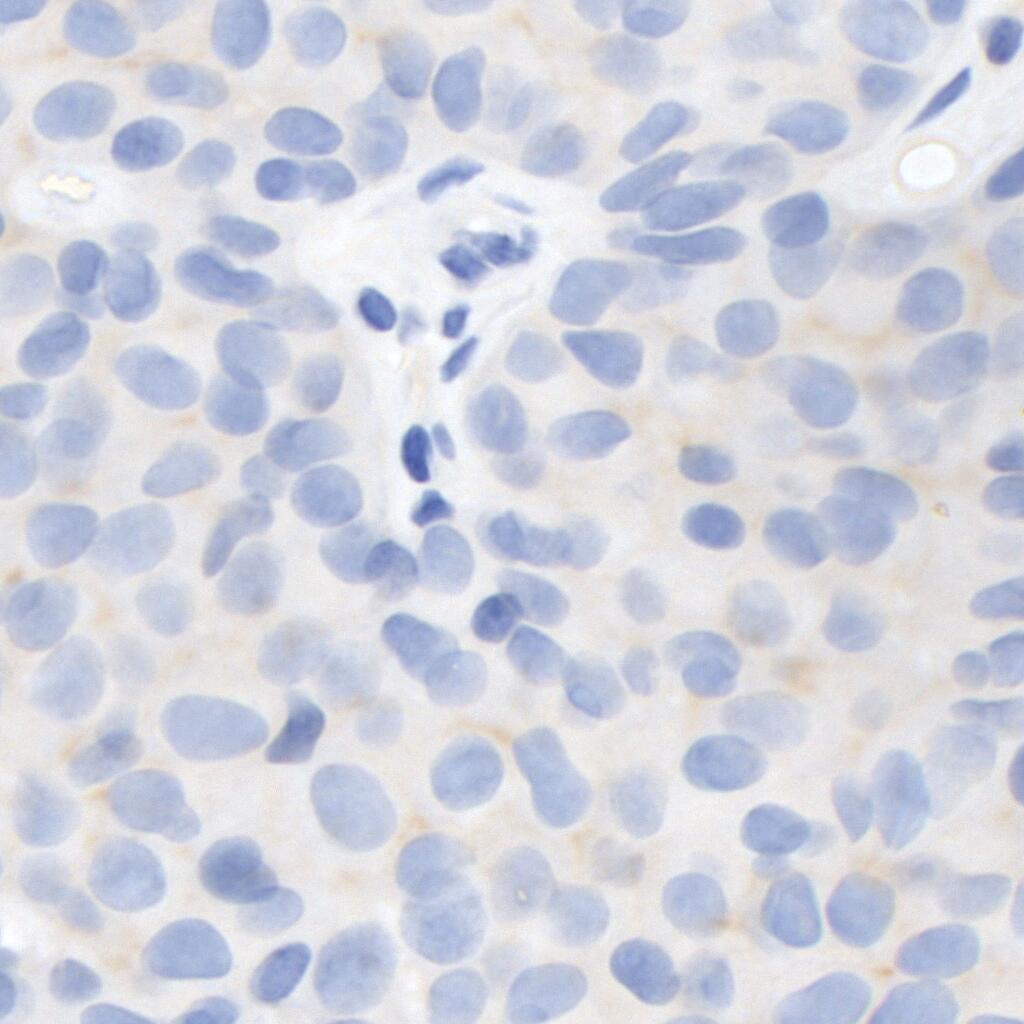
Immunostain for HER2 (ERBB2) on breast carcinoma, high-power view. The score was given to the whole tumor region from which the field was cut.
IHC score of the tumor region: 0, negative.